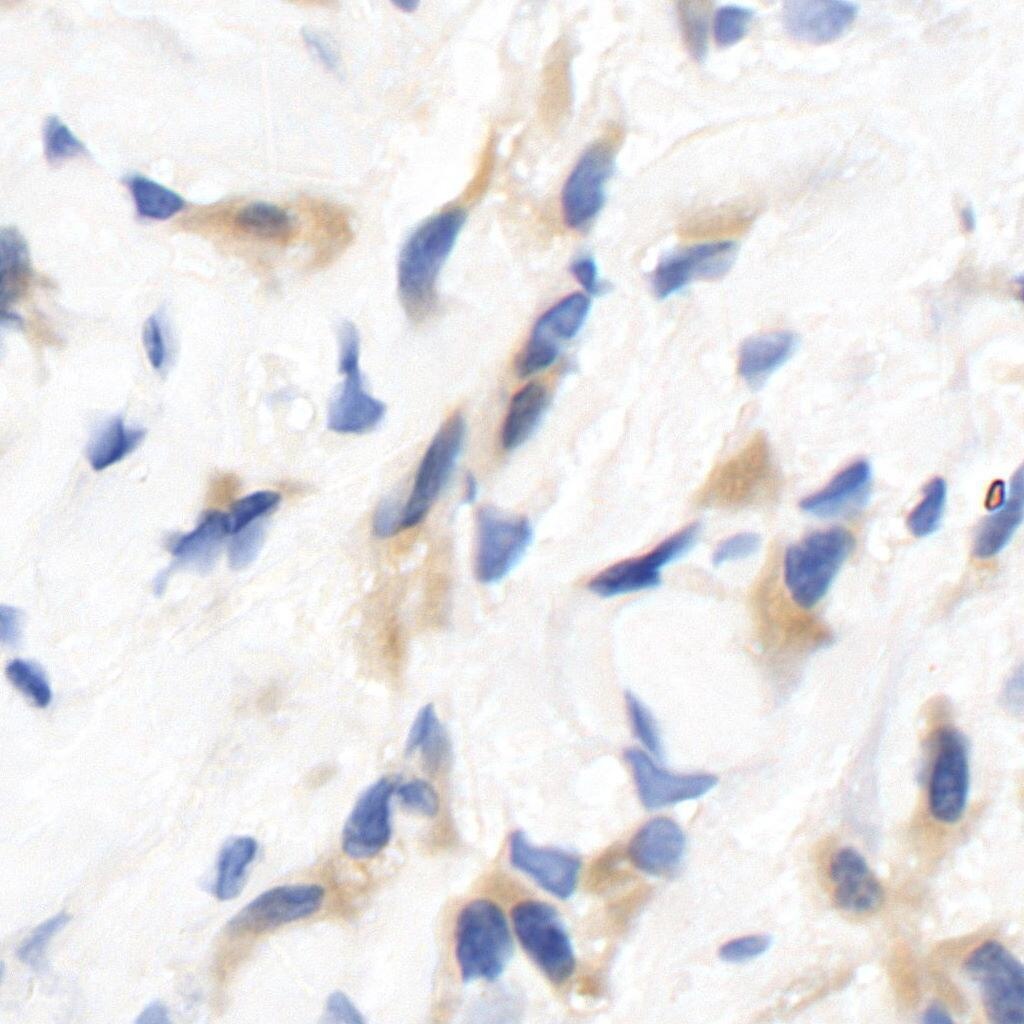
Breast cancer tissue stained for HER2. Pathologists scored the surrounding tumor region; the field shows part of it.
{"region_her2_score": "0", "interpretation": "negative"}